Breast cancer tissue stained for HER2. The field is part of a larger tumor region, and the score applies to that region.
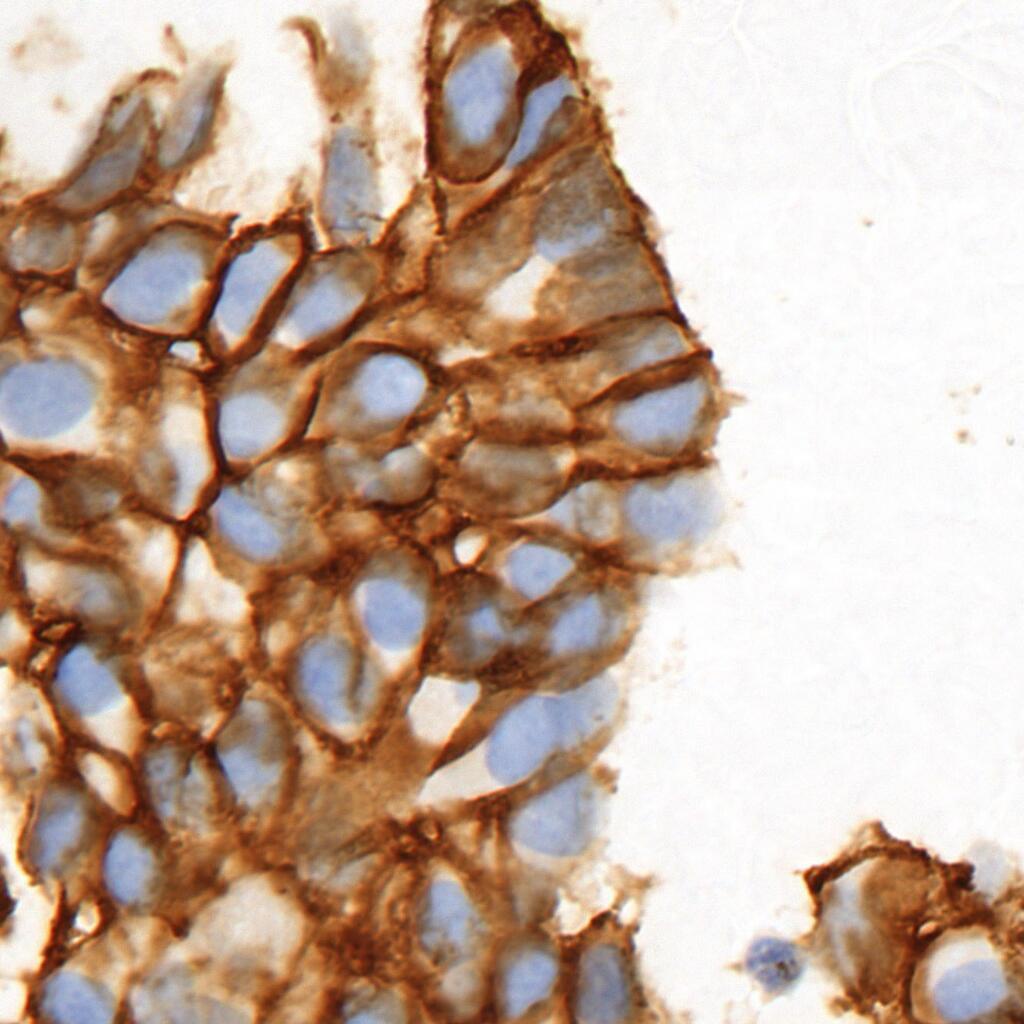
HER2 score of the region: 3+, positive. This score means strong, complete circumferential membrane staining in more than 10% of tumor cells.